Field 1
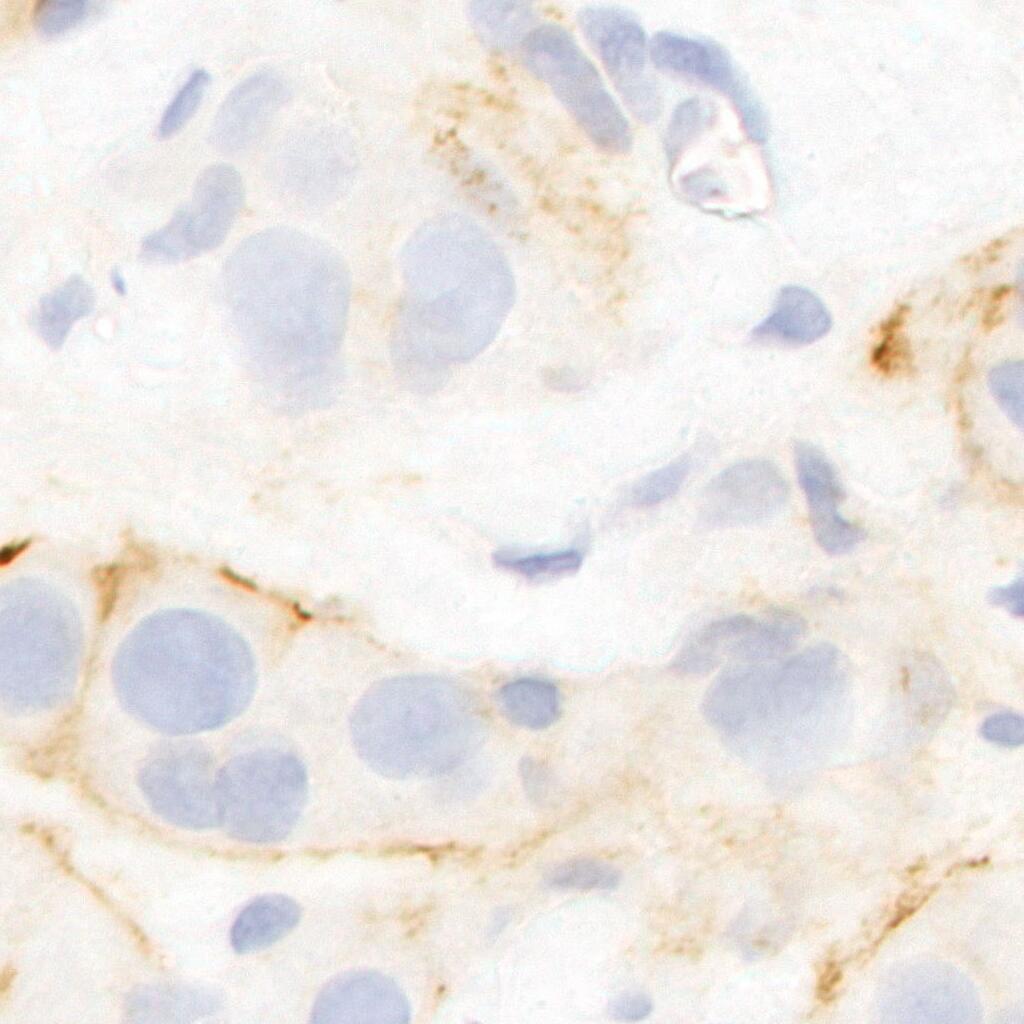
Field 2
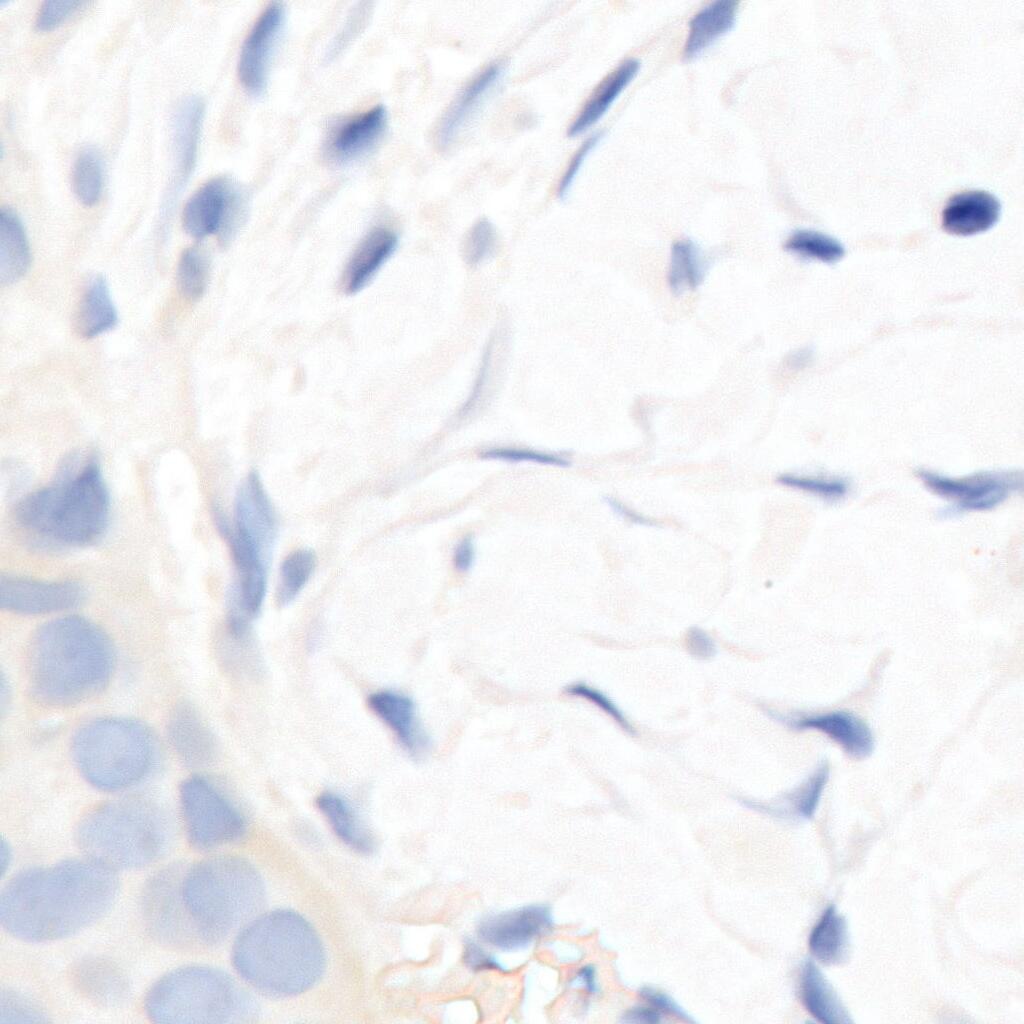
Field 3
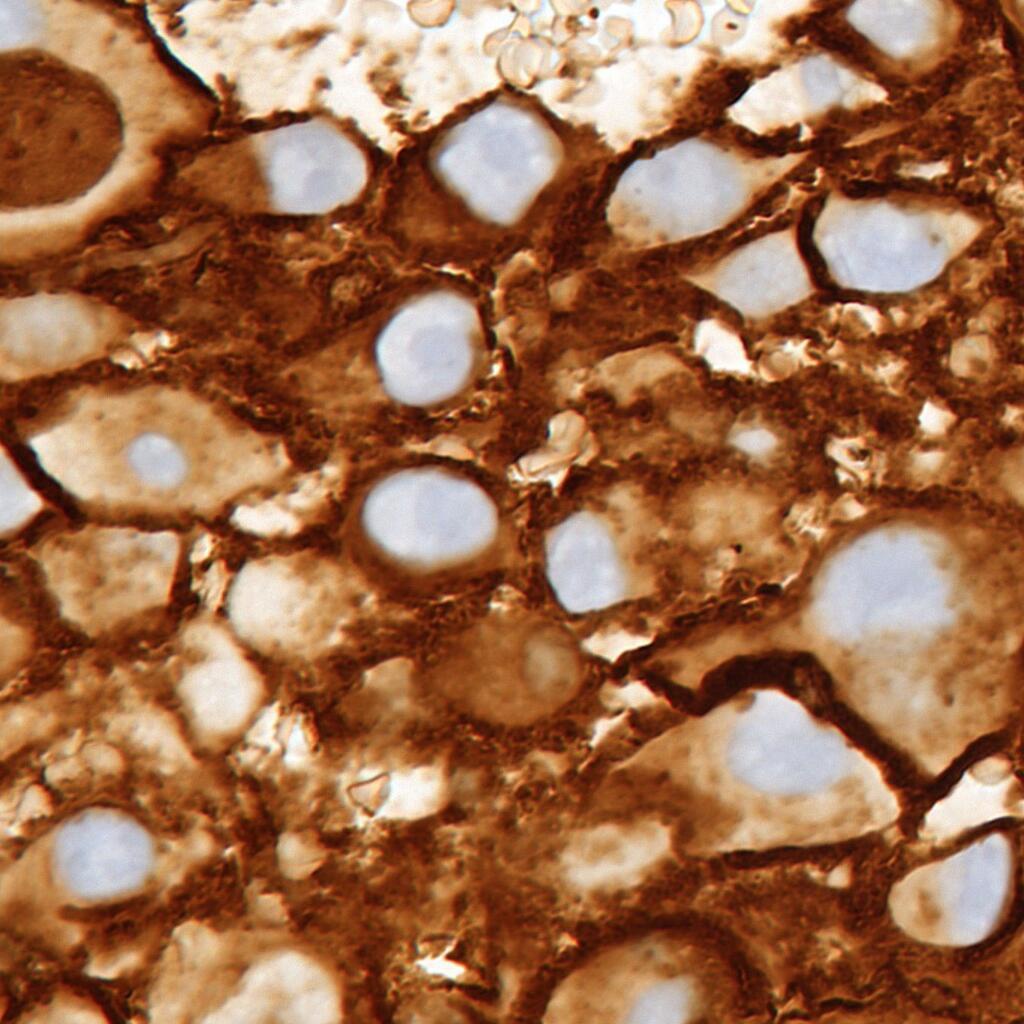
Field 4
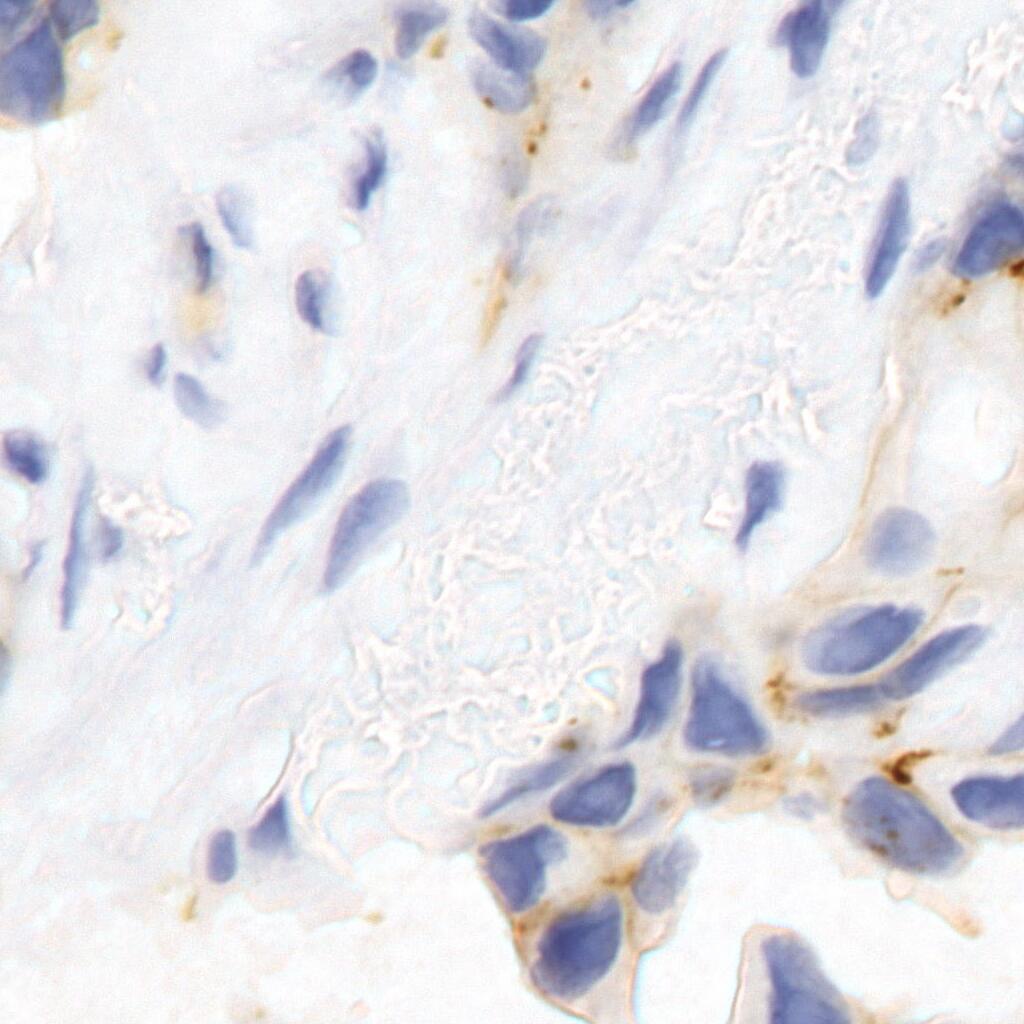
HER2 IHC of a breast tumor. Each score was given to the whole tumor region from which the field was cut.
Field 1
The region scores 1+, a score defined as faint or weak, incomplete membrane staining. The result is negative.
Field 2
The region scores 0, which is negative.
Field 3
The region is positive for HER2 by immunohistochemistry (score 3+).
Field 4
The region scores 1+, which is negative.